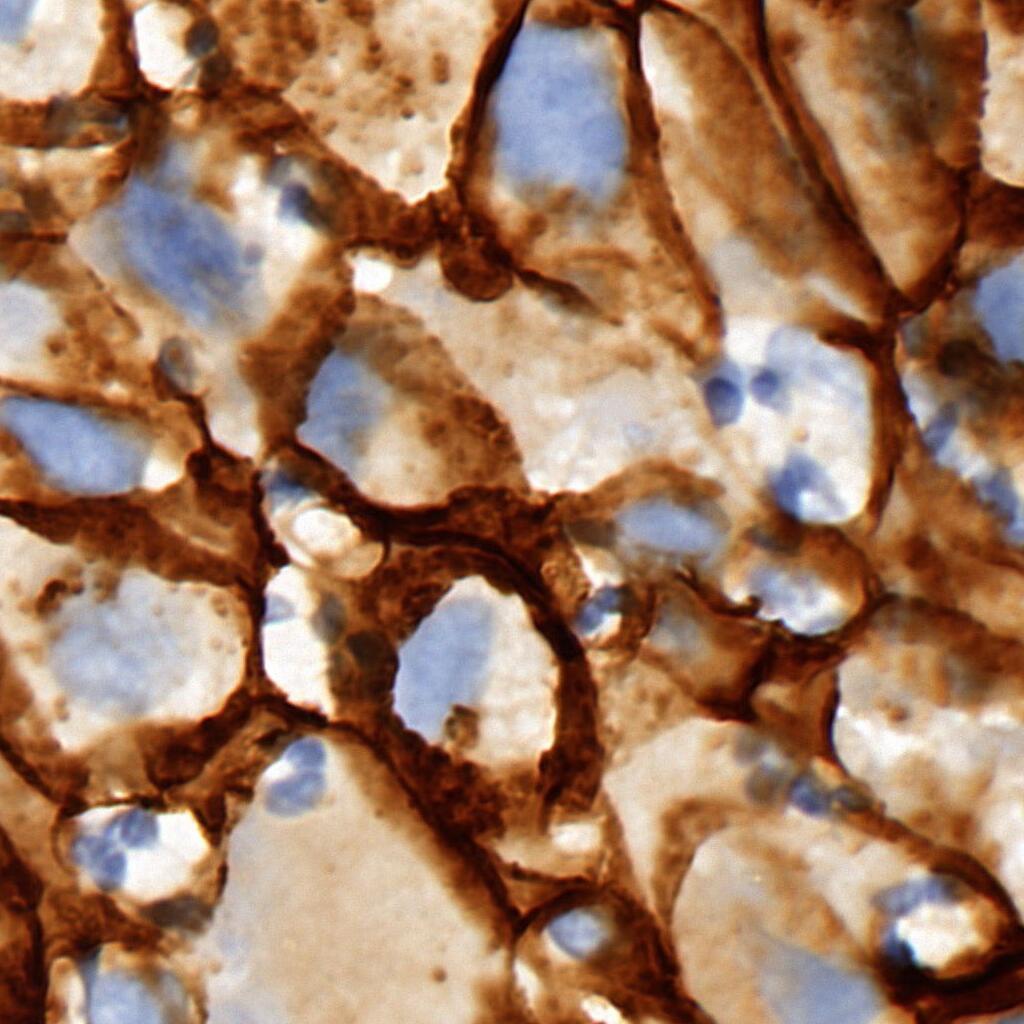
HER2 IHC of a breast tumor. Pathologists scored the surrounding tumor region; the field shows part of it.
The region is positive for HER2 by immunohistochemistry (score 3+). A patient's HER2 score is read over the whole tumor, not one field.